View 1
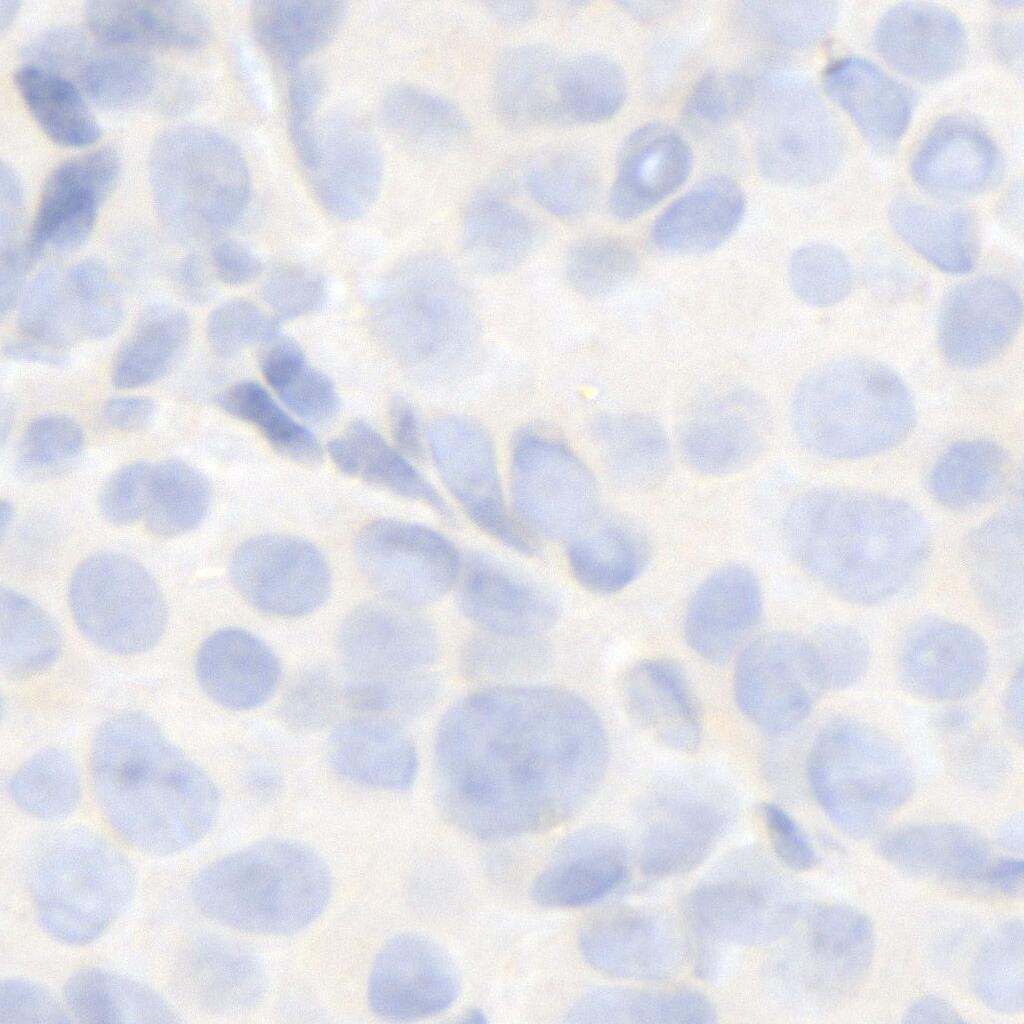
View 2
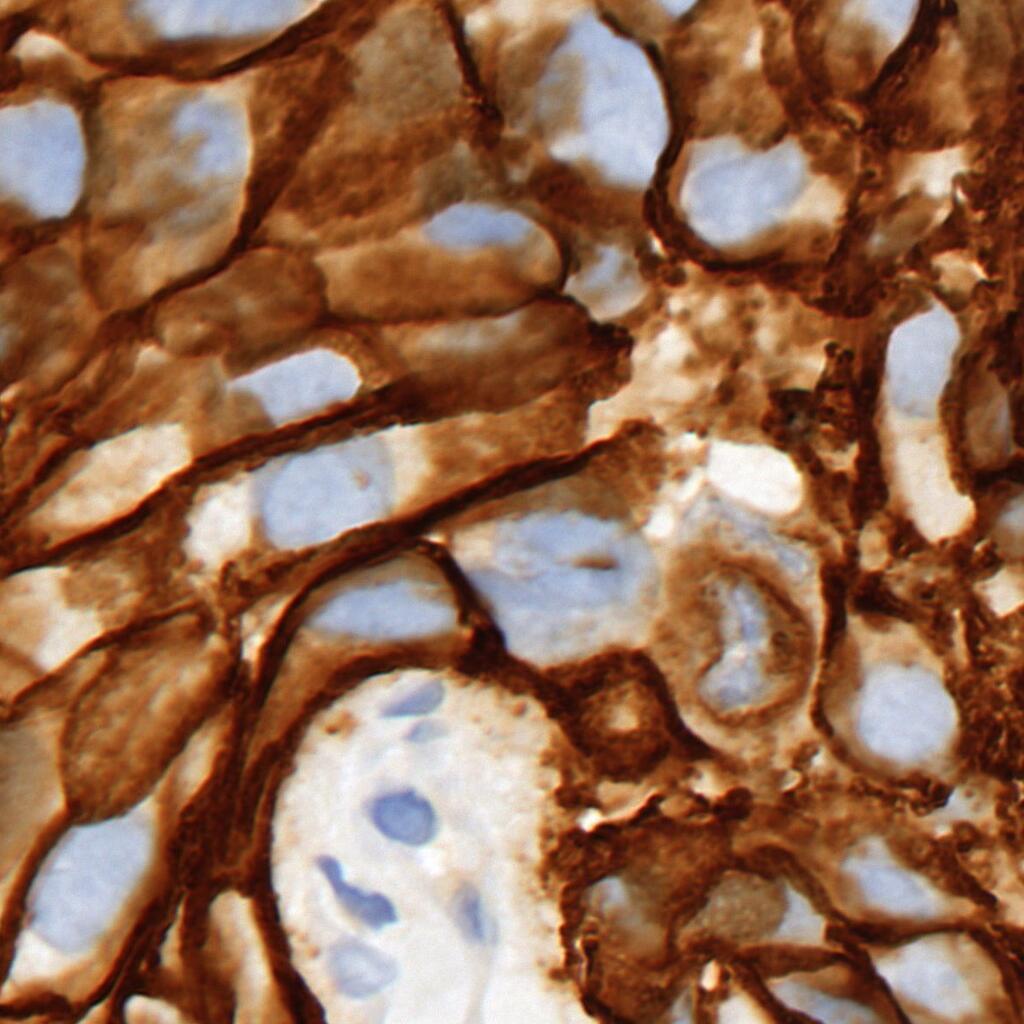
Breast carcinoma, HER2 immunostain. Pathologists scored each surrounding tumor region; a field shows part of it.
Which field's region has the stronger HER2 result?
The region of View 2 (3+) scores higher than the region of View 1 (0).
View 1: negative.
View 2: positive.